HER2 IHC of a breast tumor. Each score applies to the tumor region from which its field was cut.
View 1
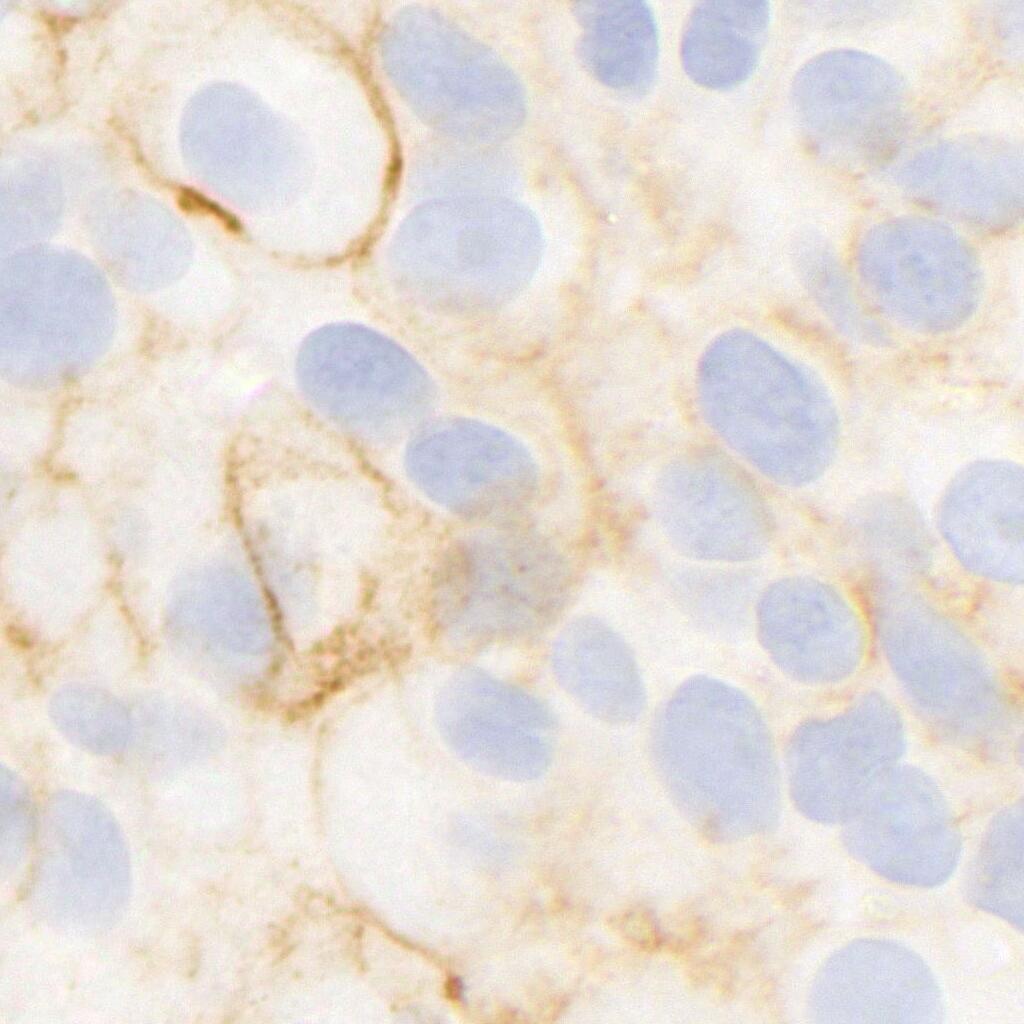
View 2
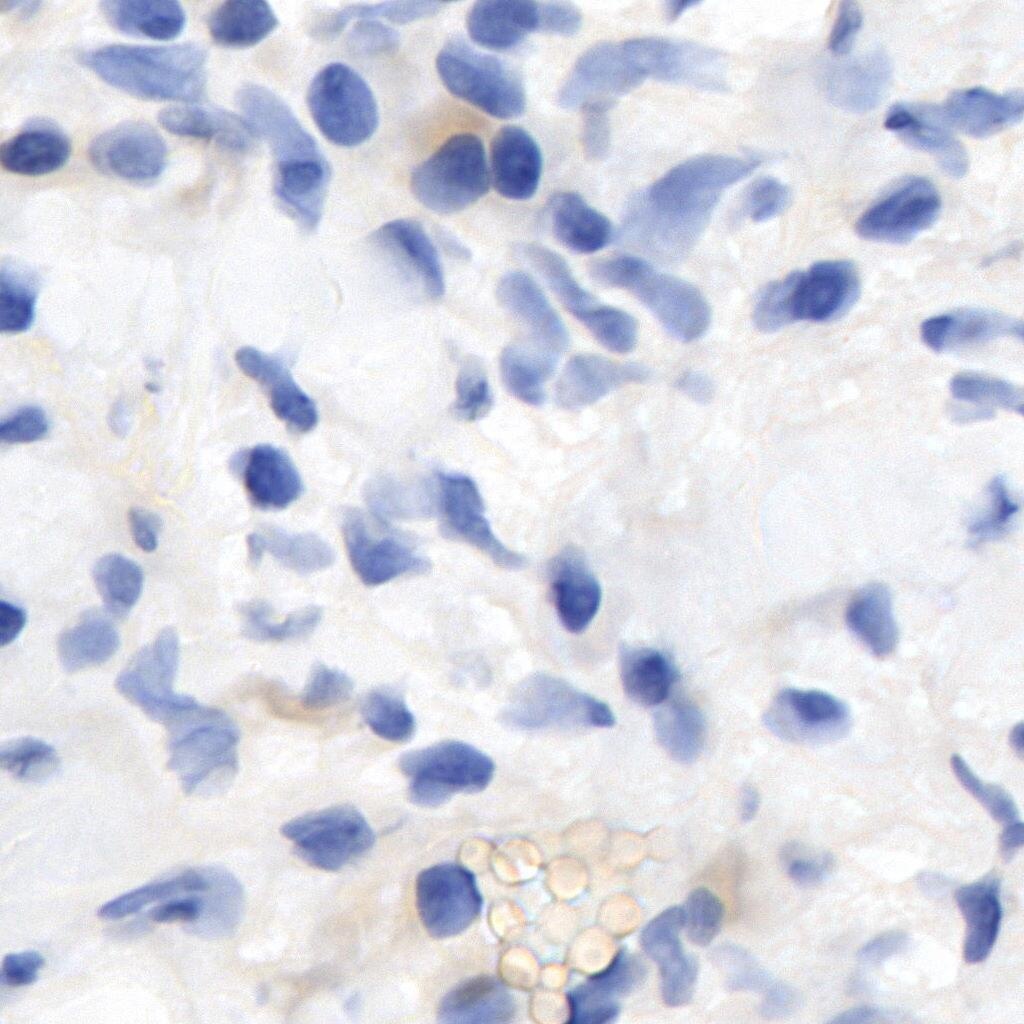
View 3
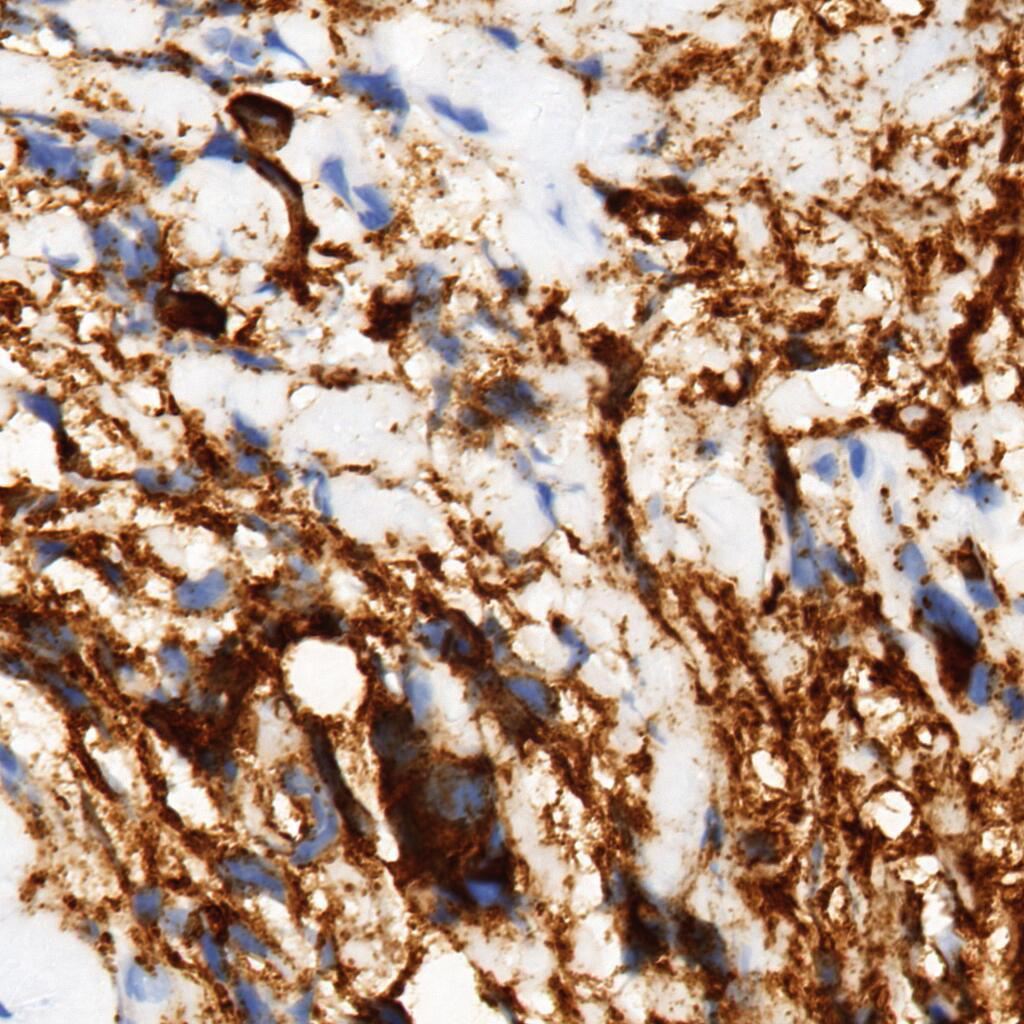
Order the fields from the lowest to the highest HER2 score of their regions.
View 2 (0), View 1 (1+), View 3 (3+).
View 1: negative.
View 2: negative.
View 3: positive.